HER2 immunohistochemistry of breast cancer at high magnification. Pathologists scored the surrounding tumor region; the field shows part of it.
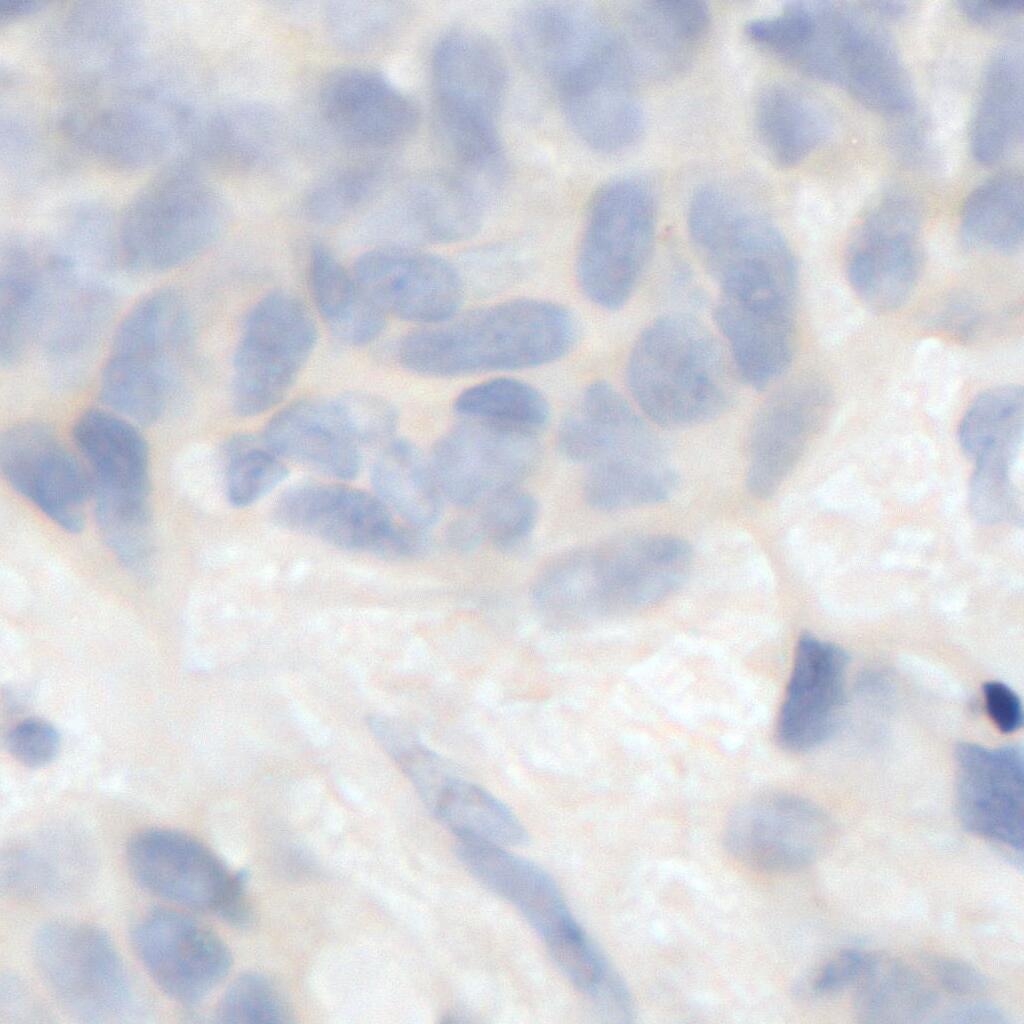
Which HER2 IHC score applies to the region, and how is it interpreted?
Region's HER2 IHC score: 1+, negative.